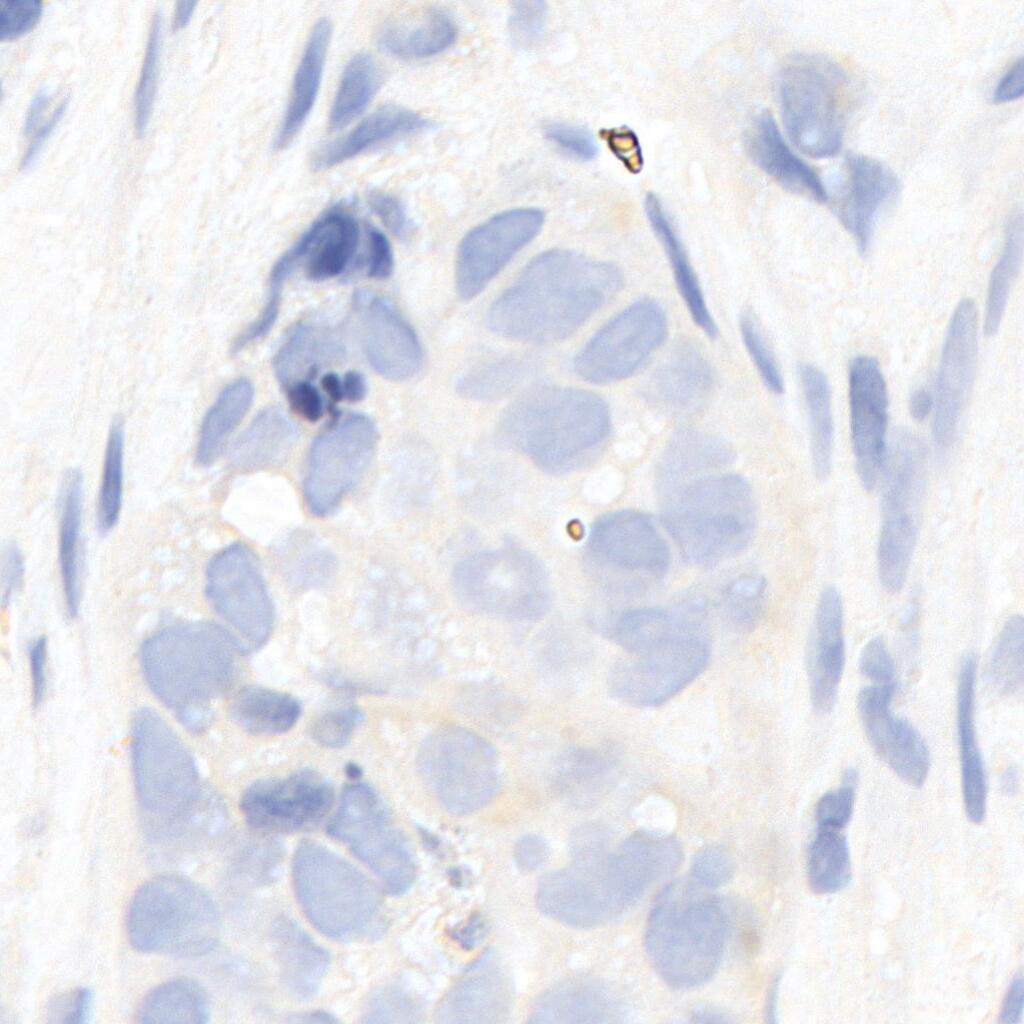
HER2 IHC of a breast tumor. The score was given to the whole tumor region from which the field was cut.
The region is negative for HER2 by immunohistochemistry (score 0).